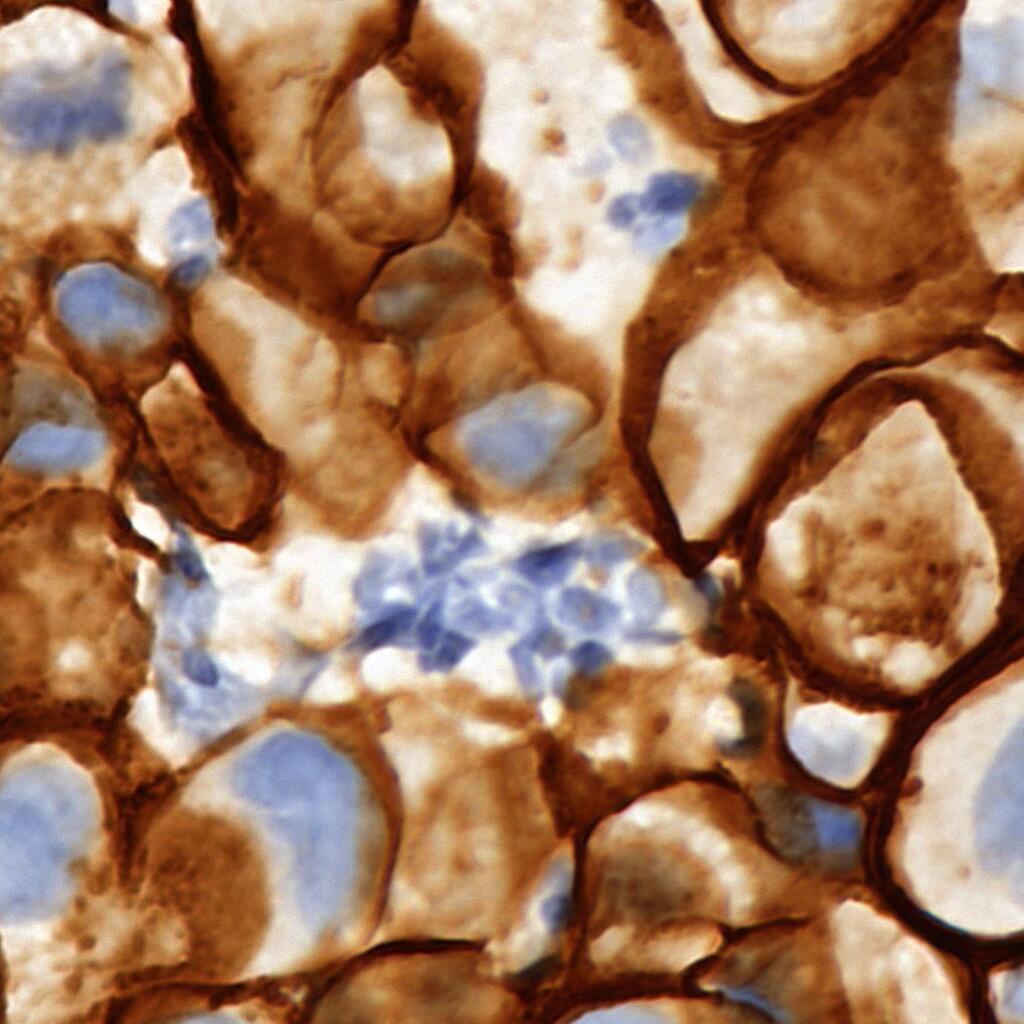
Breast carcinoma, HER2 immunostain.
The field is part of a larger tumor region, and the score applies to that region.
{"region_her2_score": "3+", "interpretation": "positive"}